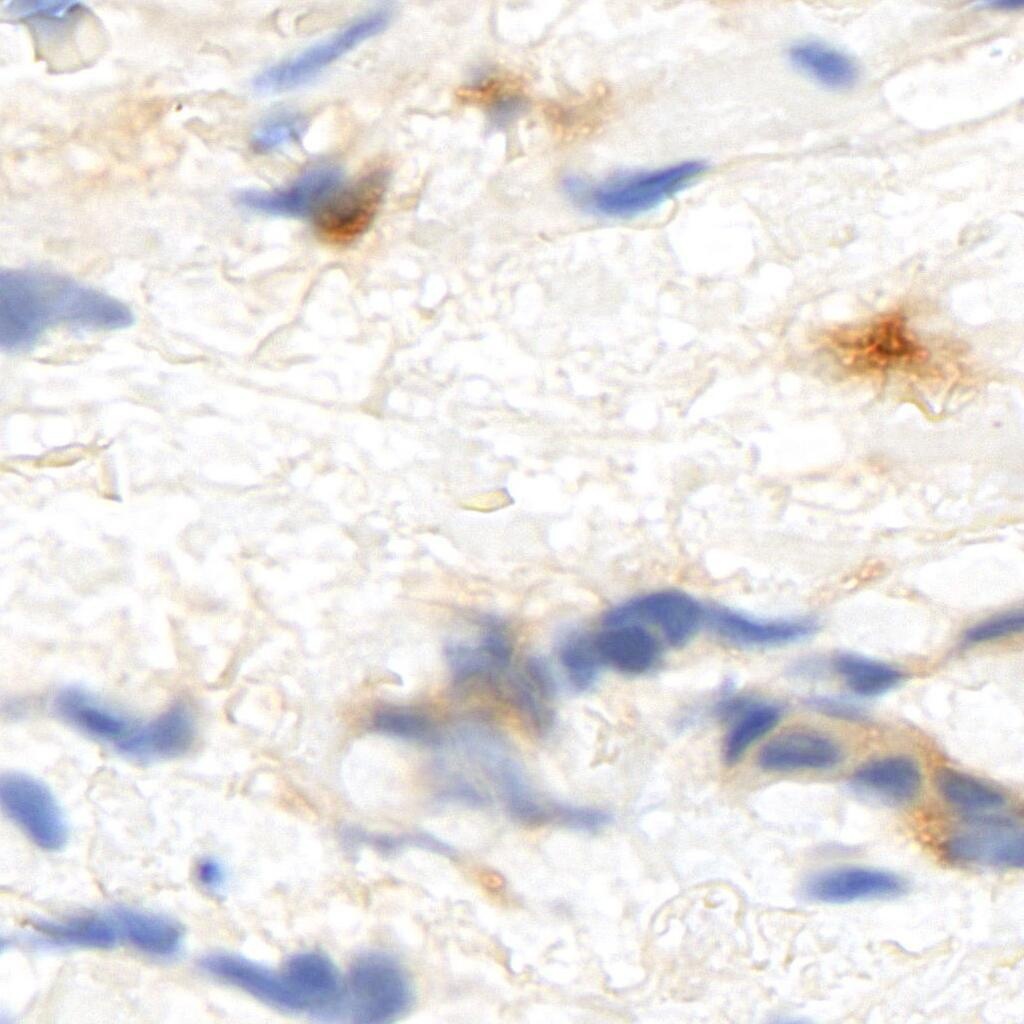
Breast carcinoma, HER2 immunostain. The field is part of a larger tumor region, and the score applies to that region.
{"region_her2_score": "0", "interpretation": "negative"}